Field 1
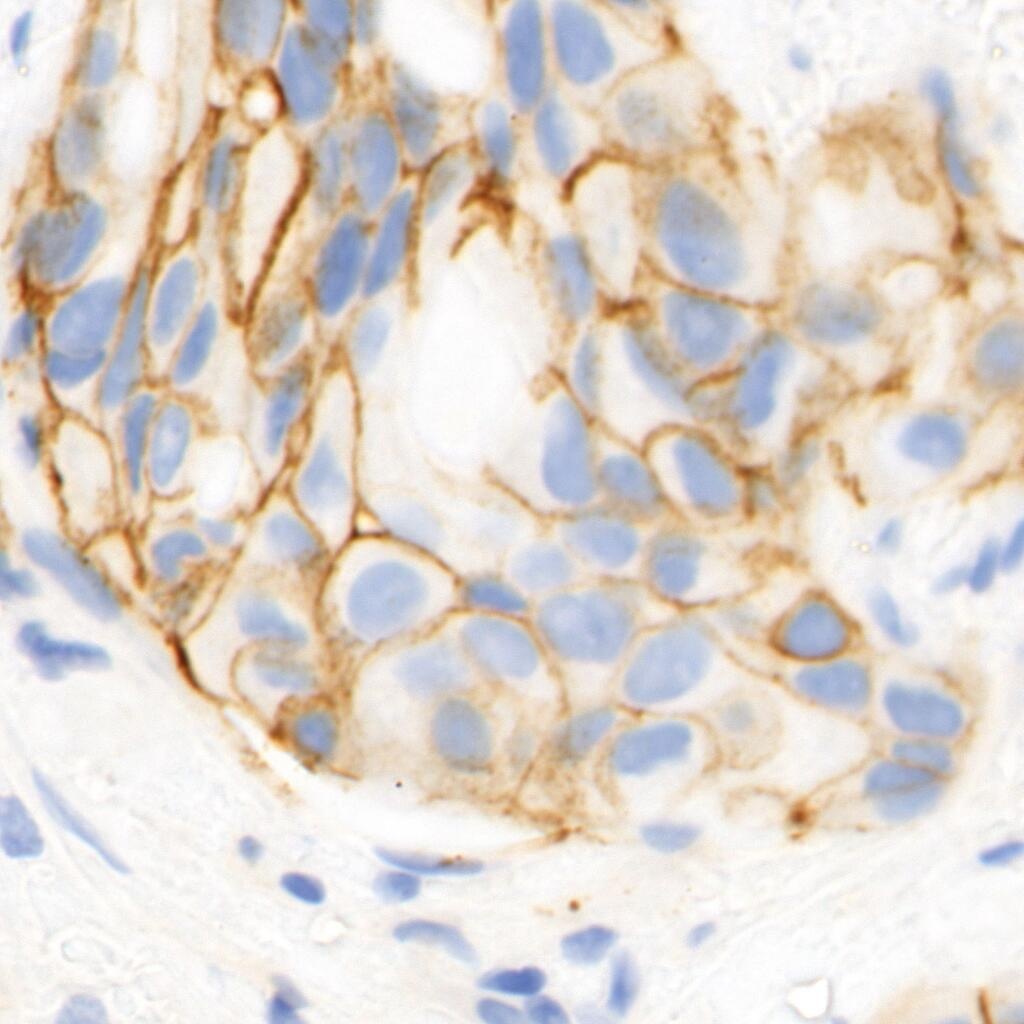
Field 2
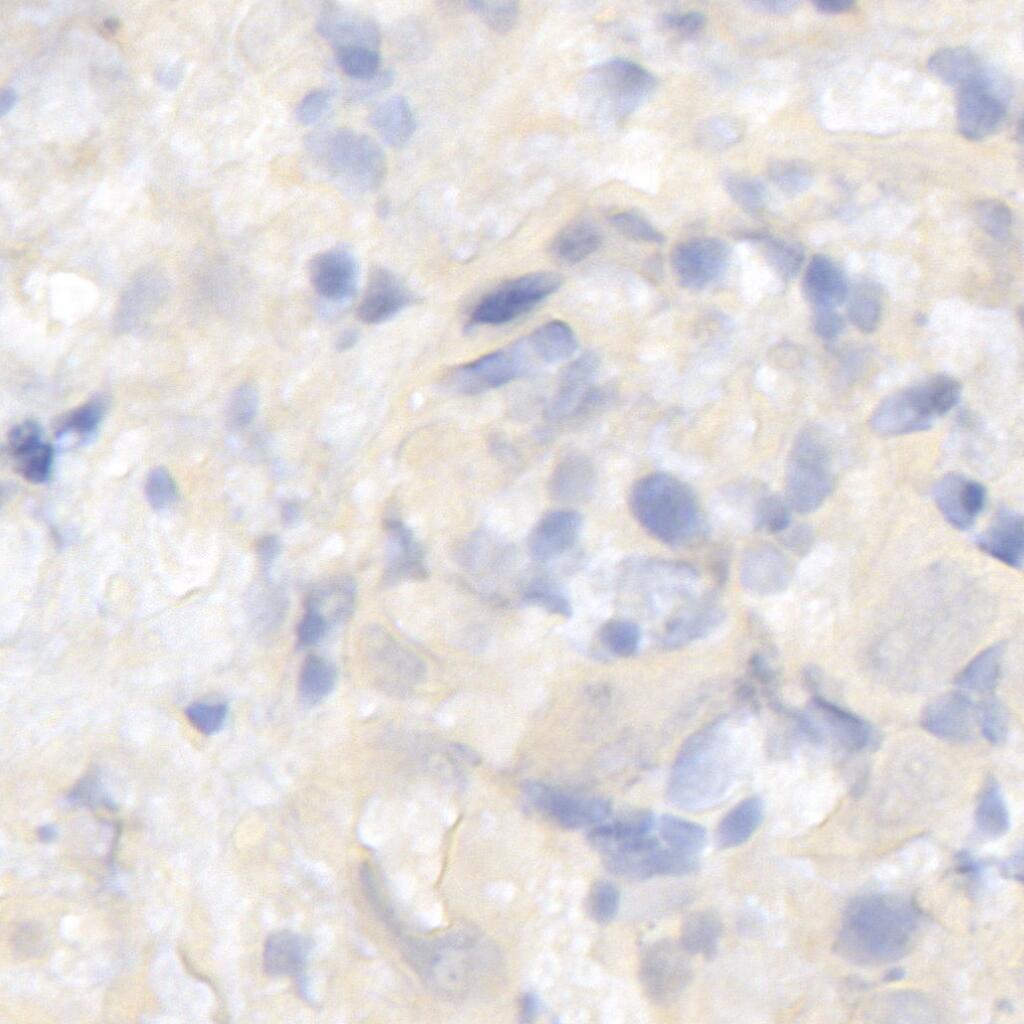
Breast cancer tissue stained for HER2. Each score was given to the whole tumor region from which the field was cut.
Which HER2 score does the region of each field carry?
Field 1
Region's HER2 IHC score: 2+ (equivocal).
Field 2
The region scores 0, which is negative.